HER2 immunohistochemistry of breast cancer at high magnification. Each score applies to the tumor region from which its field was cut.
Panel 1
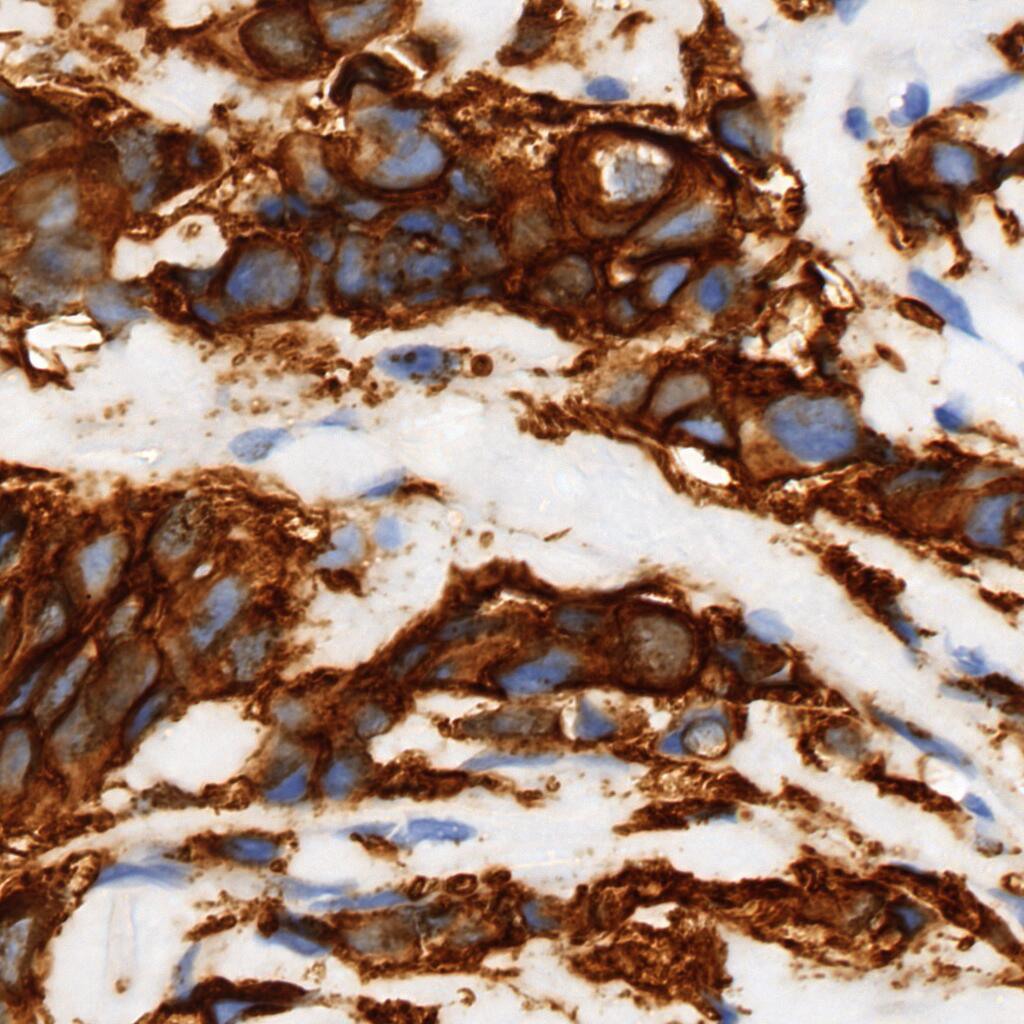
HER2 score of the region: 3+, positive. One field does not decide a patient's score, which is read over all tumor cells in the specimen.
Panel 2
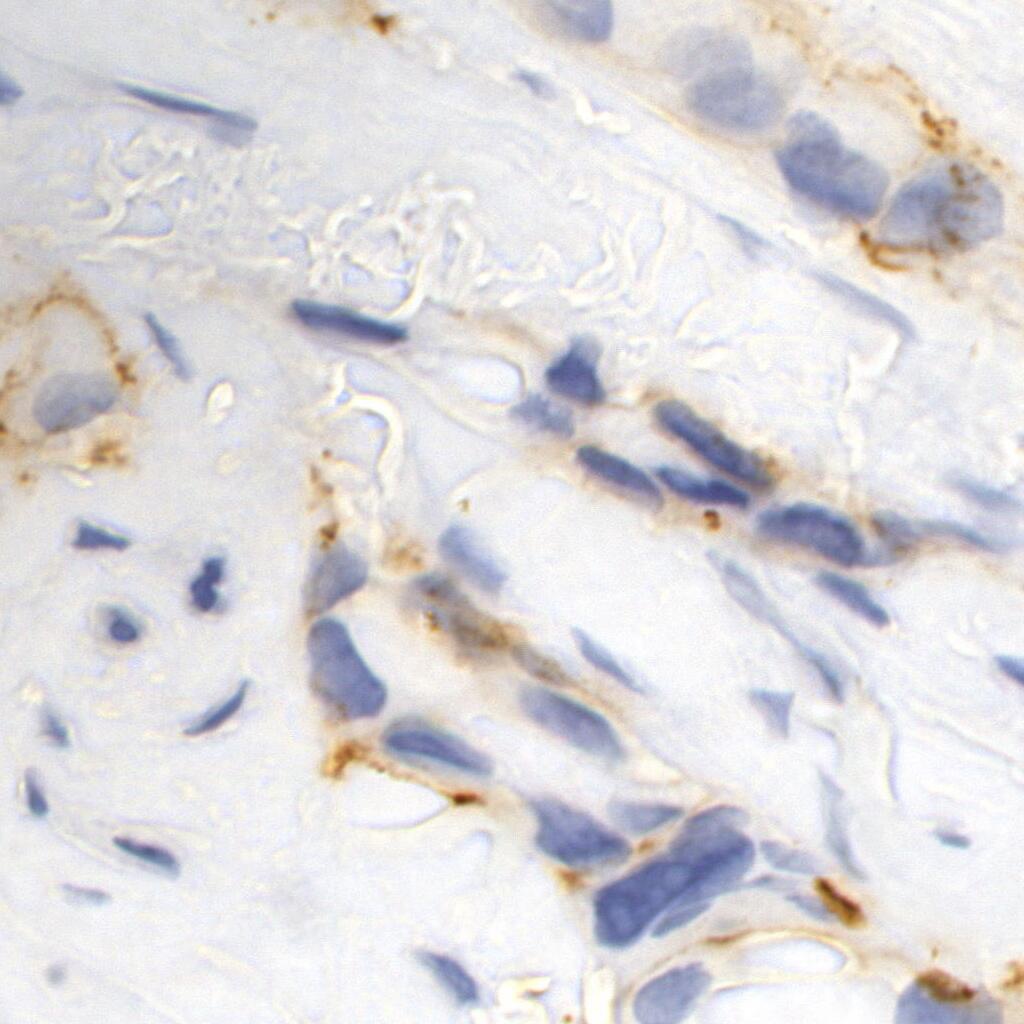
HER2 score of the region: 1+, negative.